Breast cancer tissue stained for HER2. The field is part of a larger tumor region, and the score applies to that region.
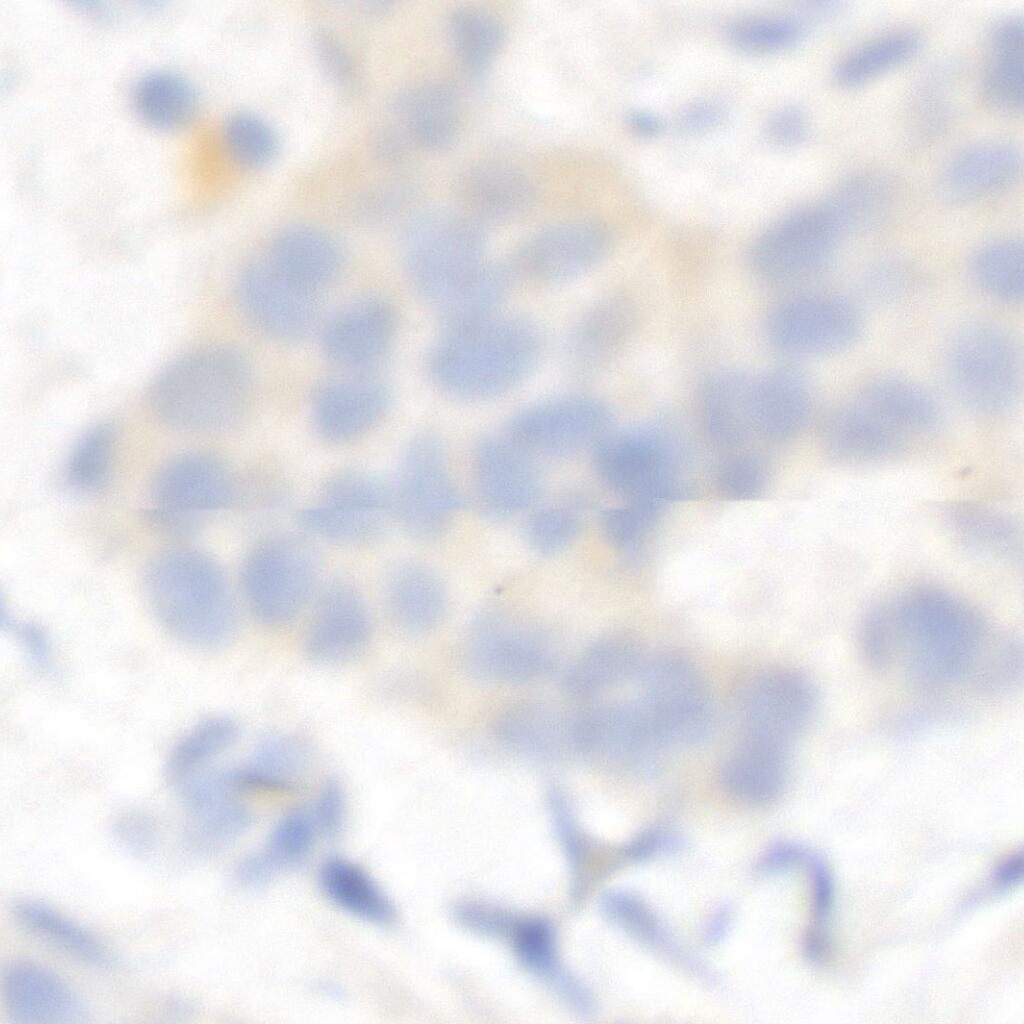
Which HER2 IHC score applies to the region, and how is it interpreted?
The region scores 0, which is negative.